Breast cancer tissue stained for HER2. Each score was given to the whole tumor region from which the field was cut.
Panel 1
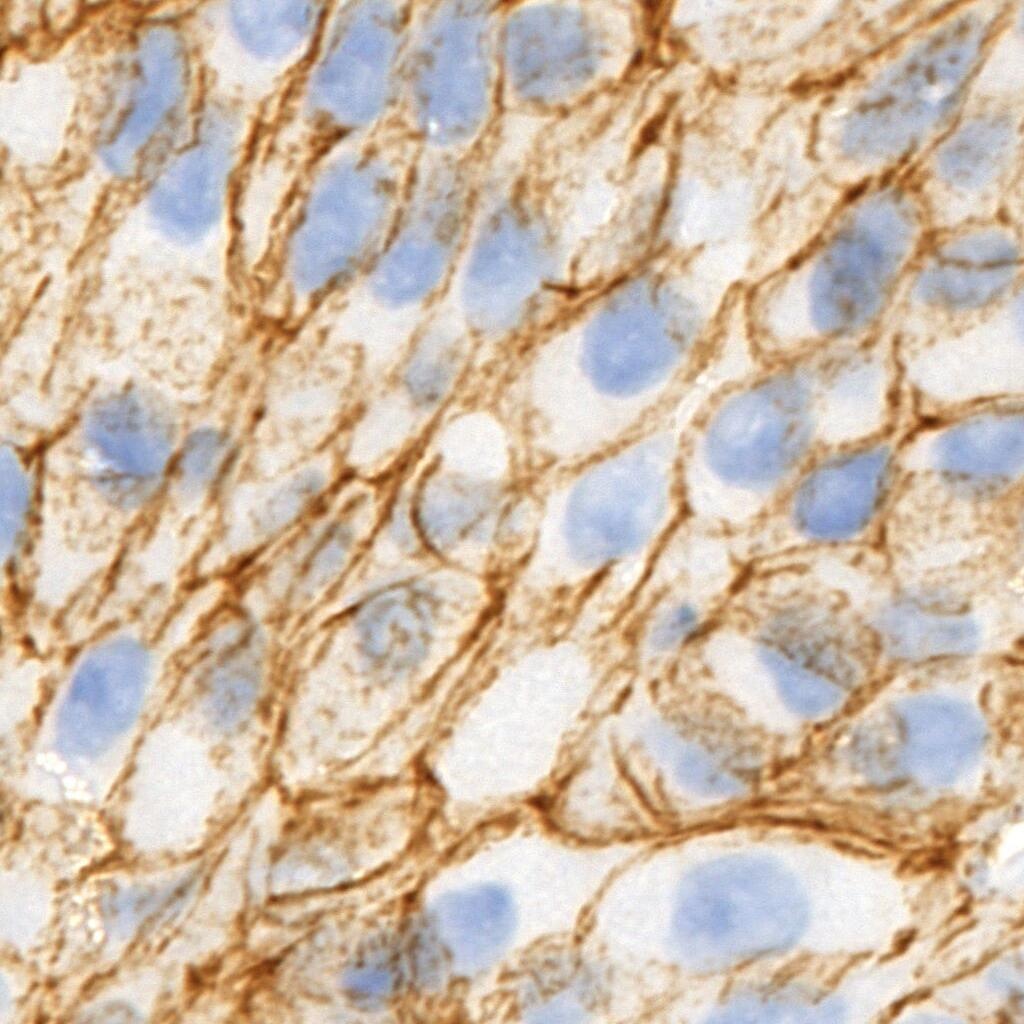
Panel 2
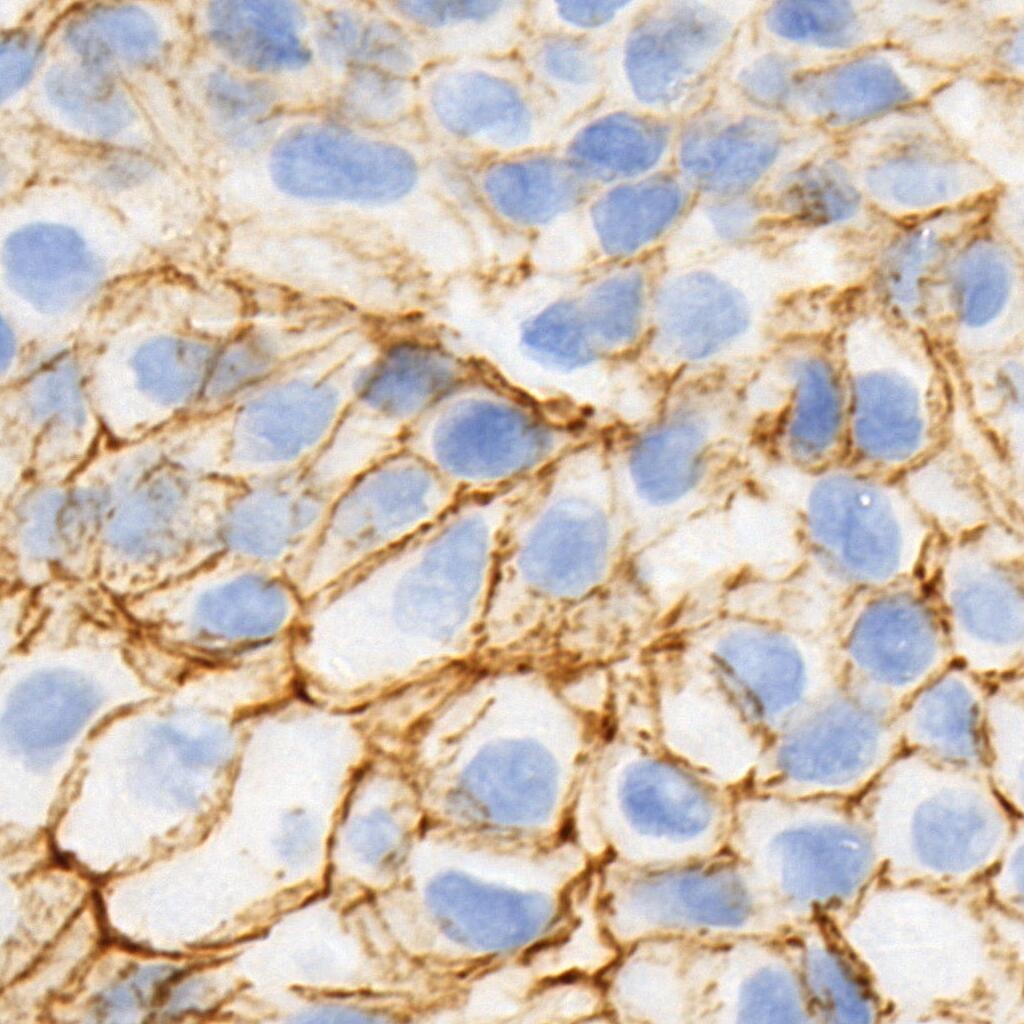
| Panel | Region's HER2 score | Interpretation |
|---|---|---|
| 1 | 2+ | equivocal |
| 2 | 2+ | equivocal |